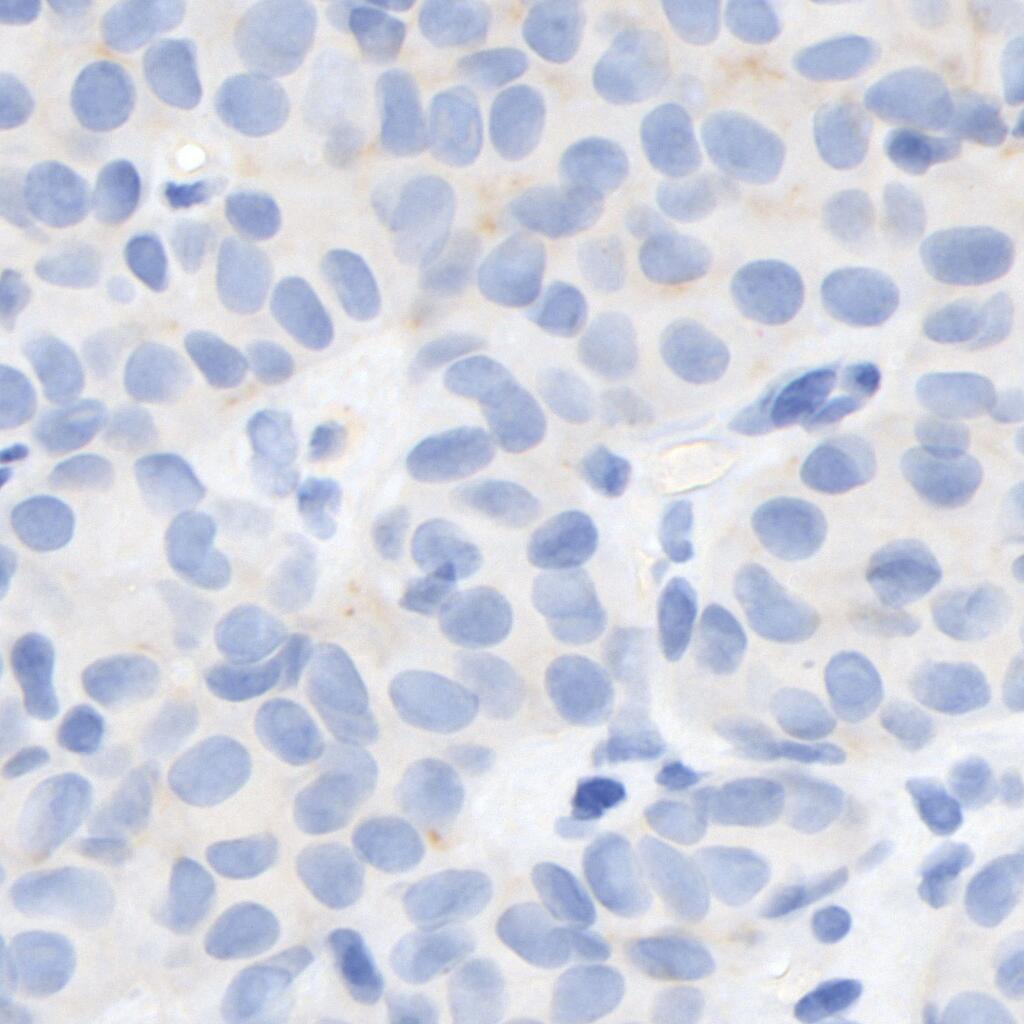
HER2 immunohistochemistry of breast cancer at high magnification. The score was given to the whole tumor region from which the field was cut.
HER2 score of the region: 0, negative.